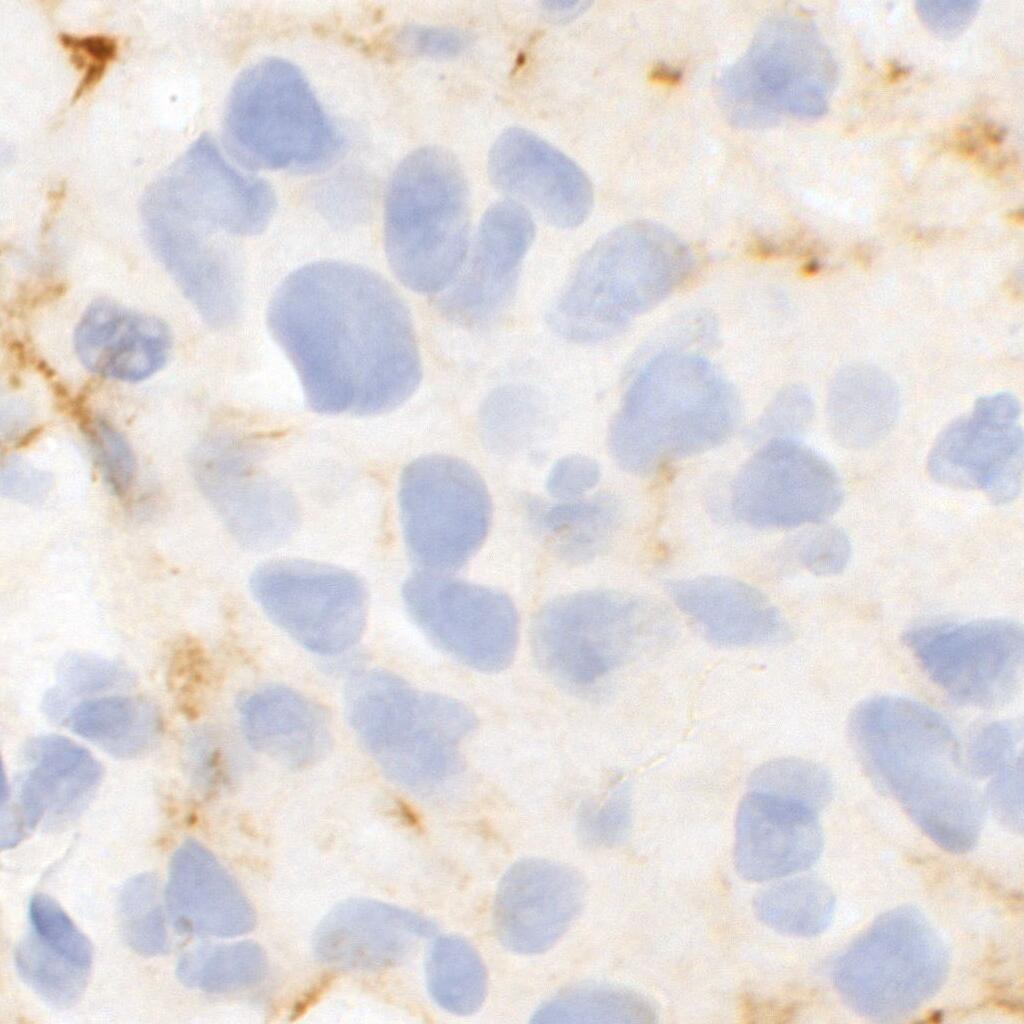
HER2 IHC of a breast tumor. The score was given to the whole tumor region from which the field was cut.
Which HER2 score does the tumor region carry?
The region is negative for HER2 by immunohistochemistry (score 1+).